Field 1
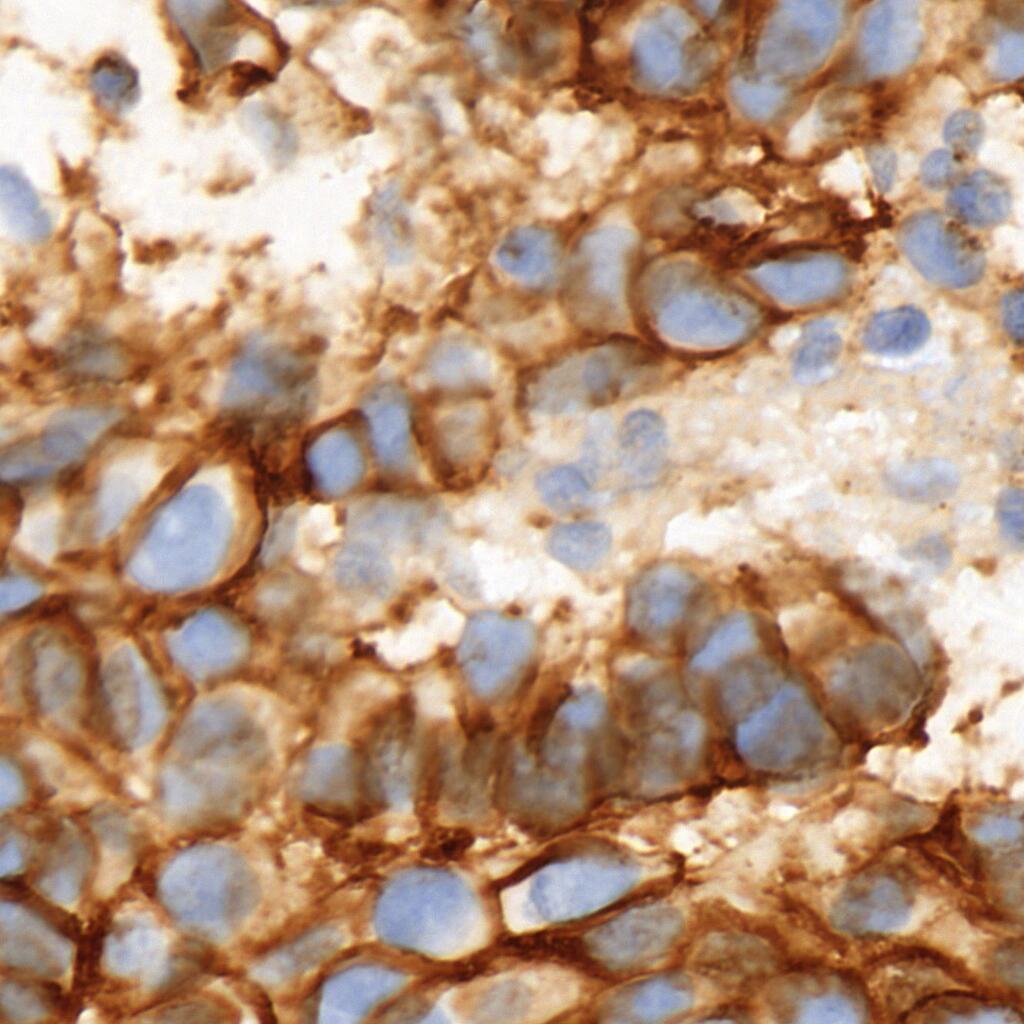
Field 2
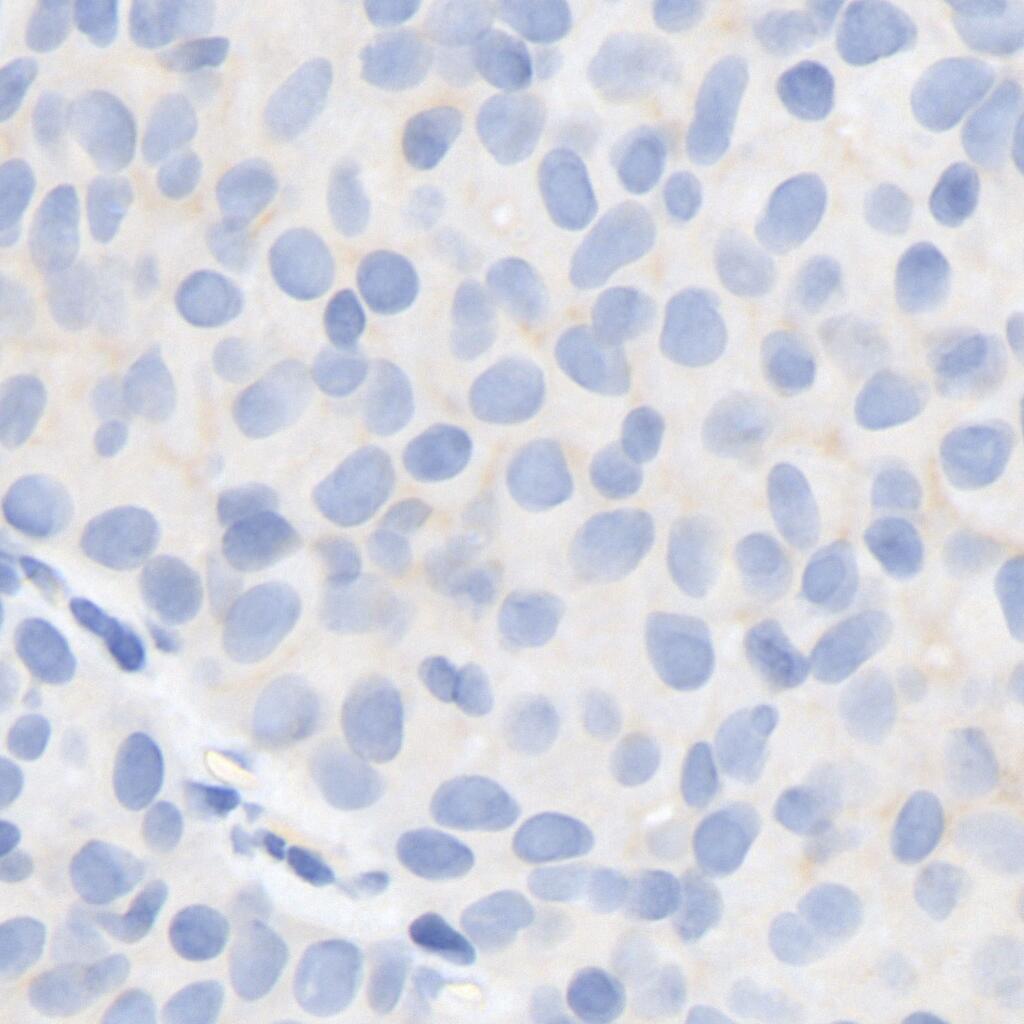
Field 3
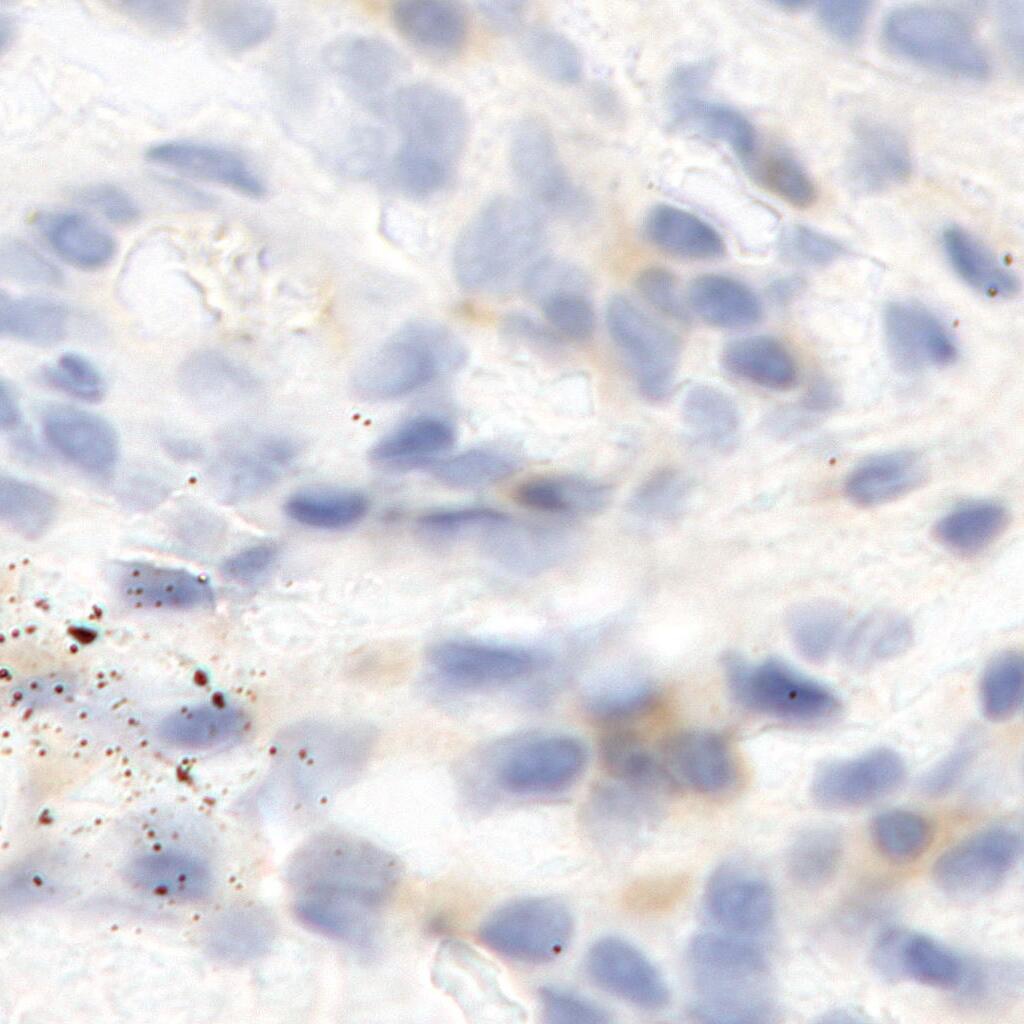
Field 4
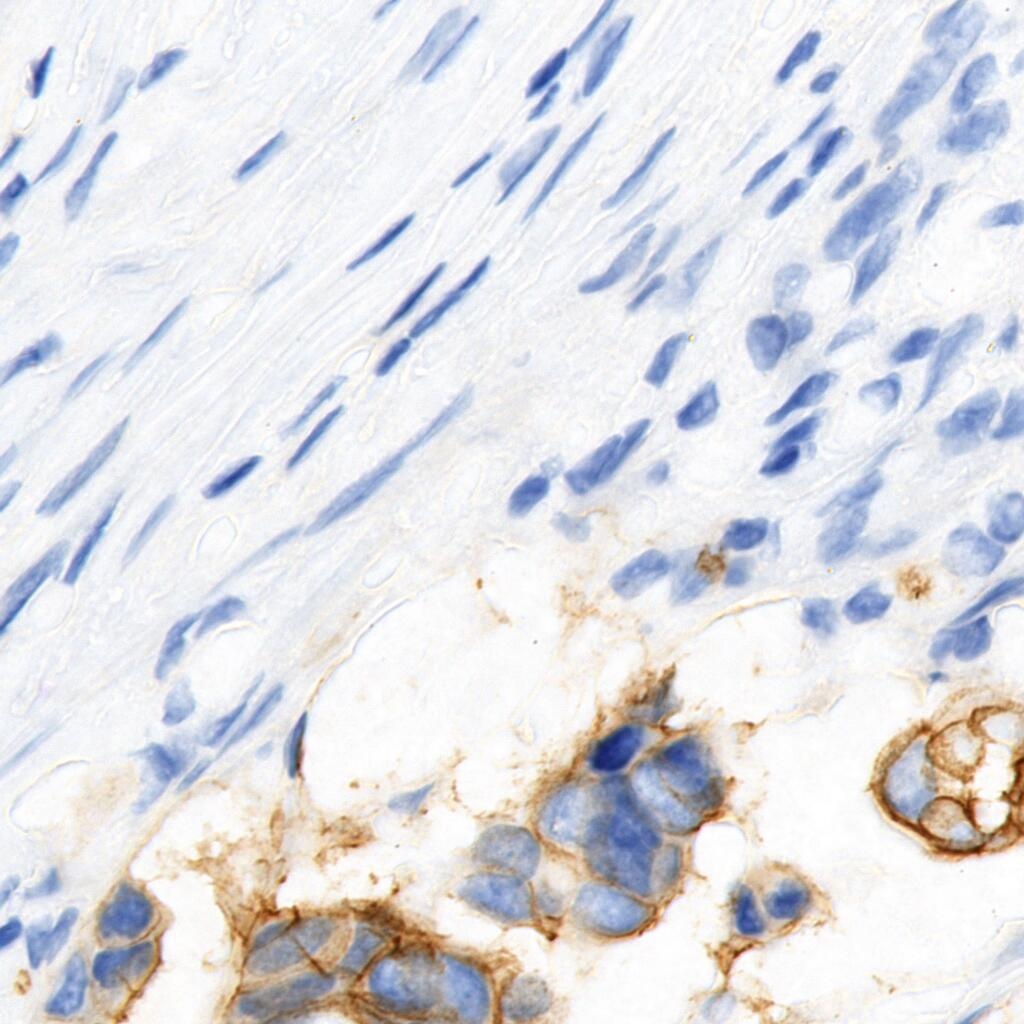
Breast cancer tissue stained for HER2.
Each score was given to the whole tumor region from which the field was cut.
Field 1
HER2 score of the region: 3+, positive.
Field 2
IHC score of the tumor region: 0, negative.
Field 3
HER2 score of the region: 0, negative.
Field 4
The region is equivocal for HER2 by immunohistochemistry (score 2+).